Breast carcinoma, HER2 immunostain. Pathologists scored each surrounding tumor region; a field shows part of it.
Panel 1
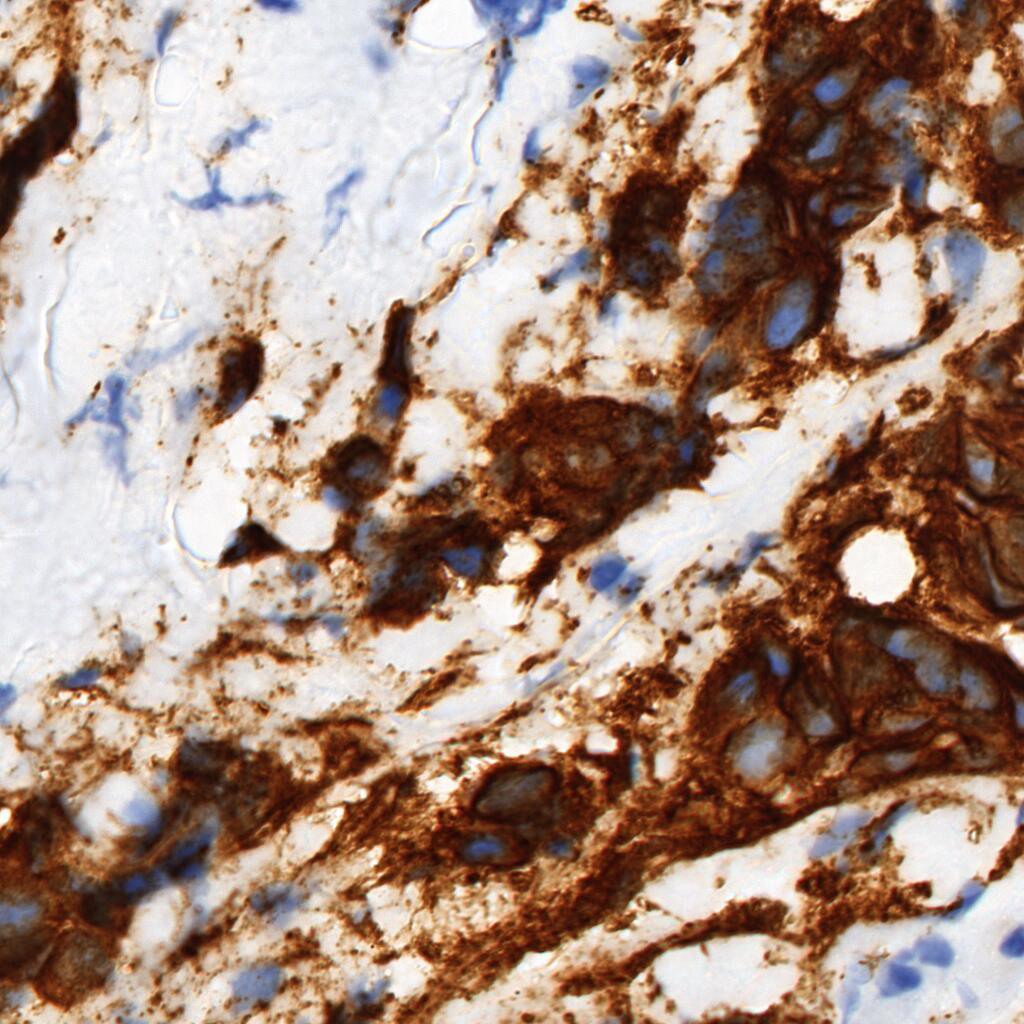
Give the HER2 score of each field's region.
The region scores 3+, which is positive.
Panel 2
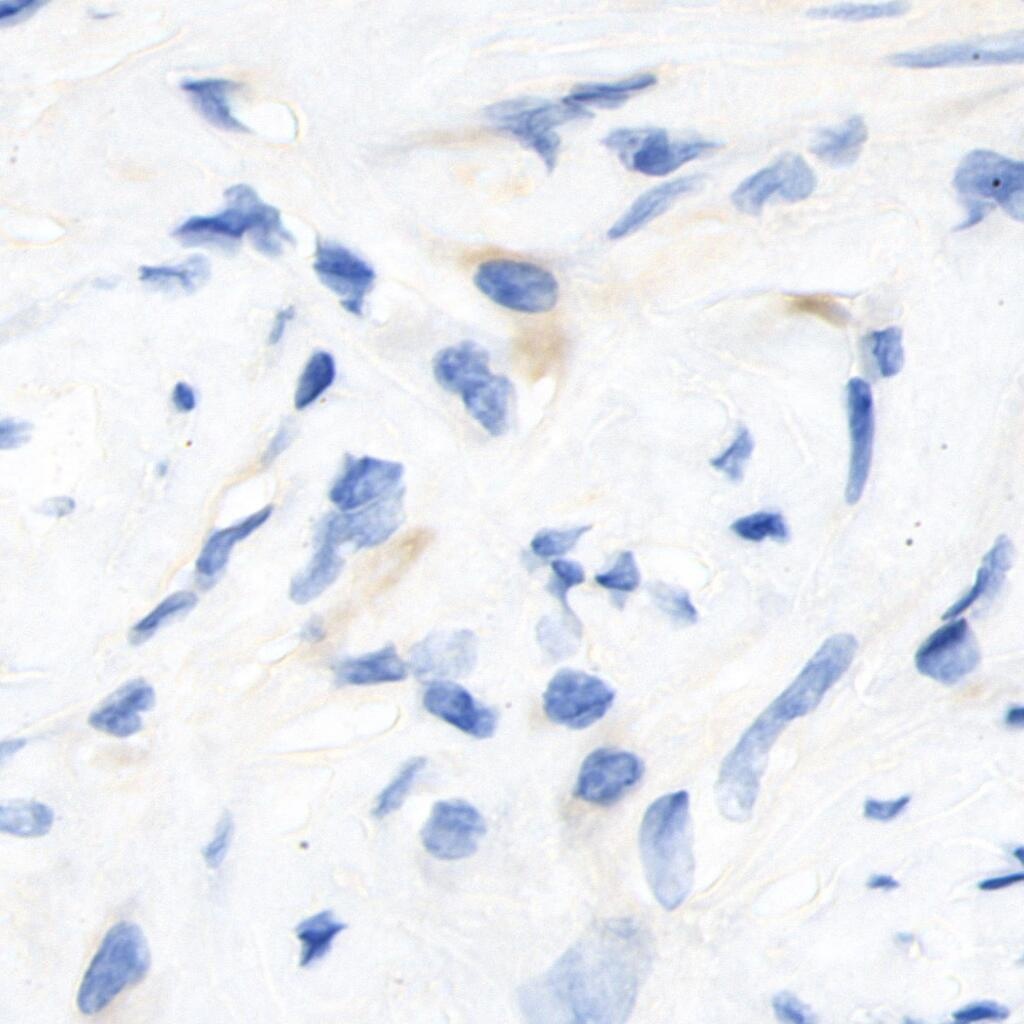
Region's HER2 IHC score: 0, negative.
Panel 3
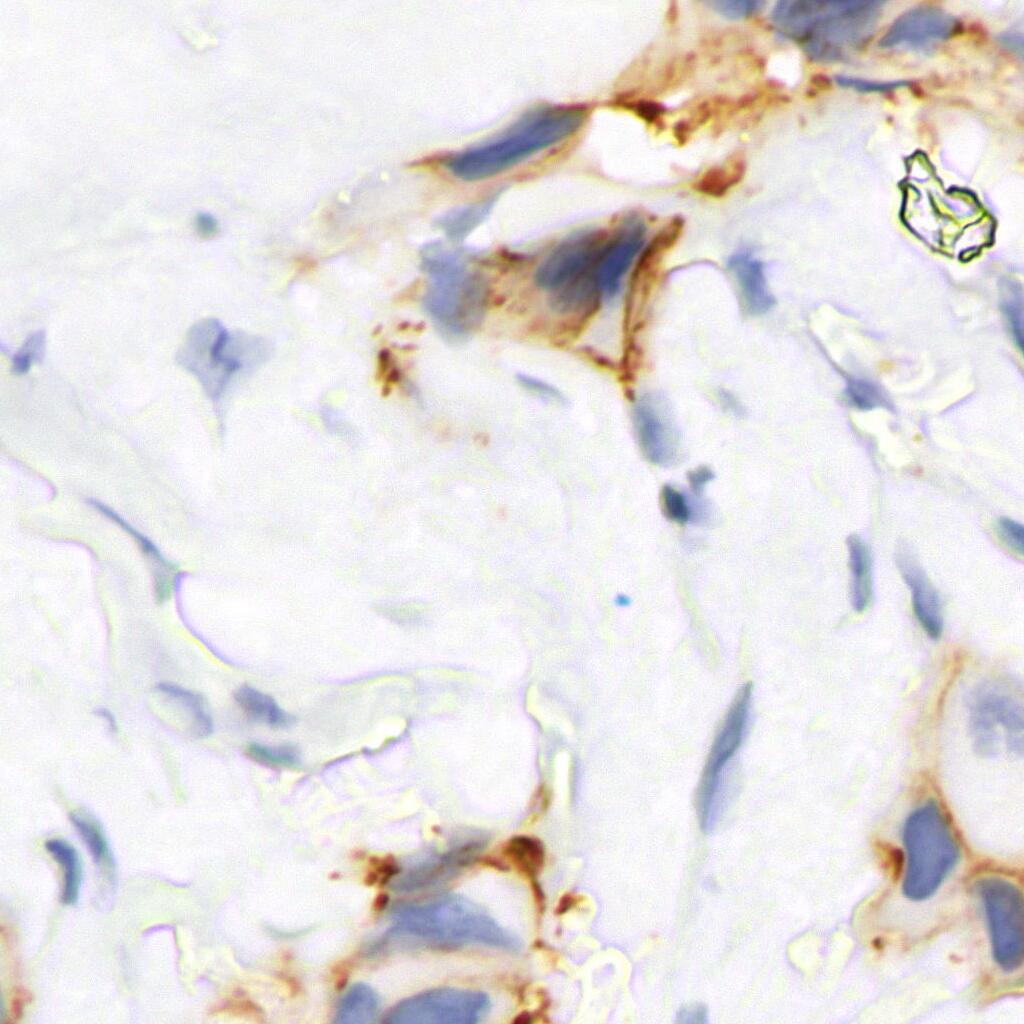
The region is negative for HER2 by immunohistochemistry (score 1+).